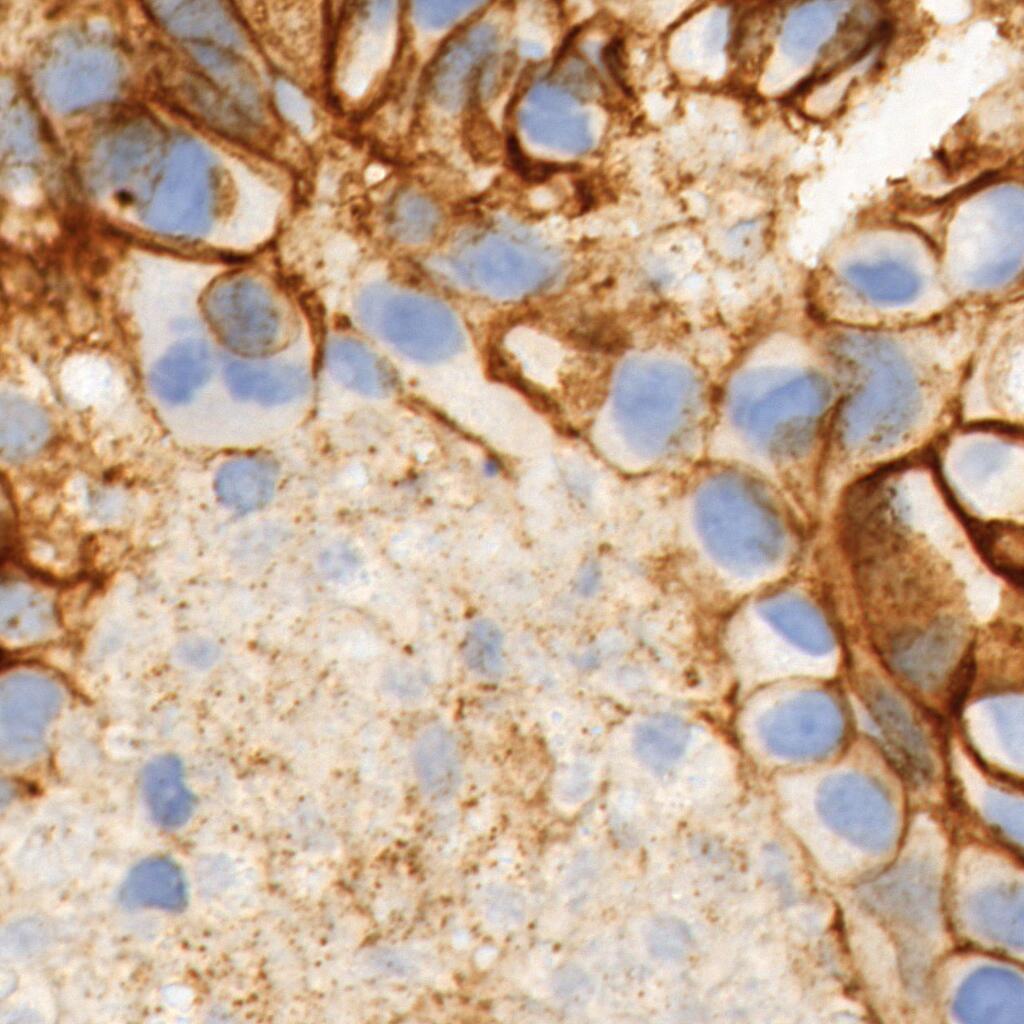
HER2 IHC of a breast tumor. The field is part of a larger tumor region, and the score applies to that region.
HER2 score of the region: 3+, positive.